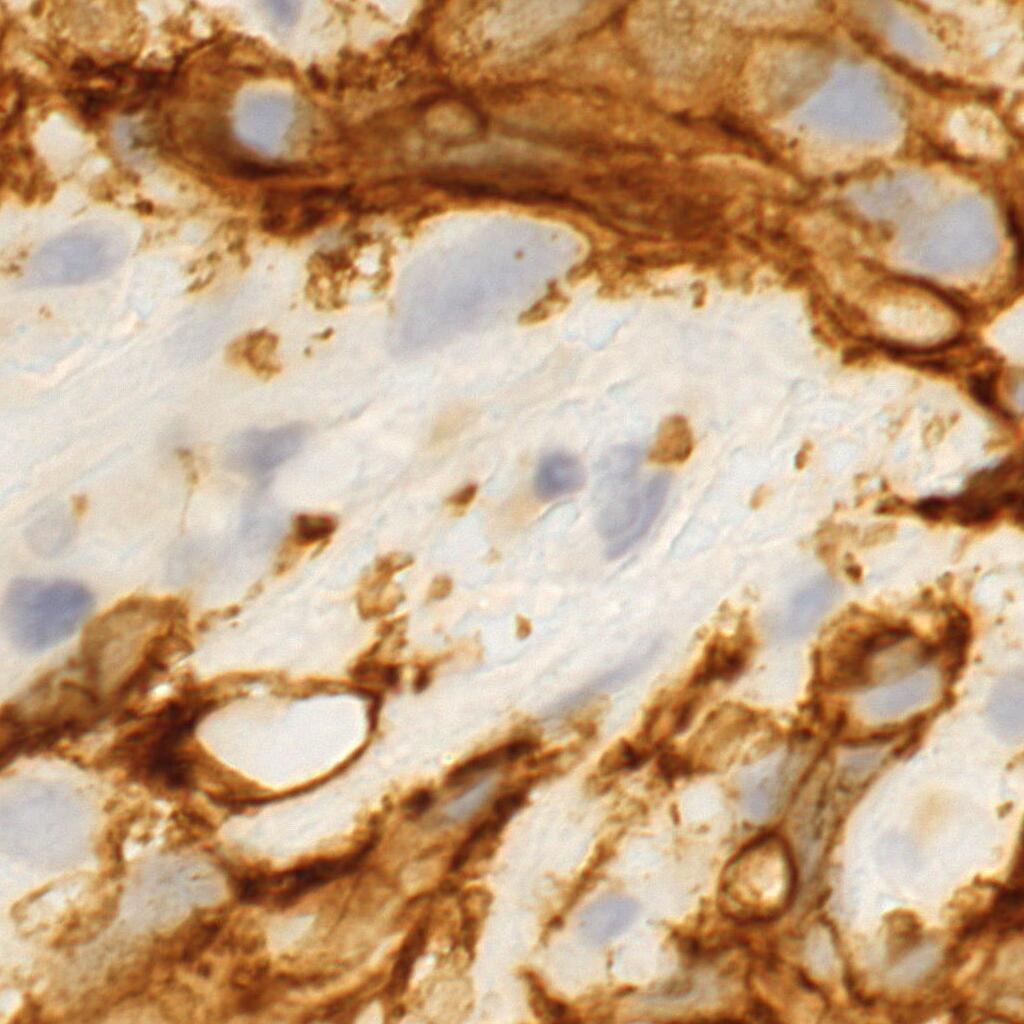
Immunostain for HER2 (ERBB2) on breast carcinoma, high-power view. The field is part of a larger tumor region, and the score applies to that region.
Region's HER2 IHC score: 3+
Interpretation: positive